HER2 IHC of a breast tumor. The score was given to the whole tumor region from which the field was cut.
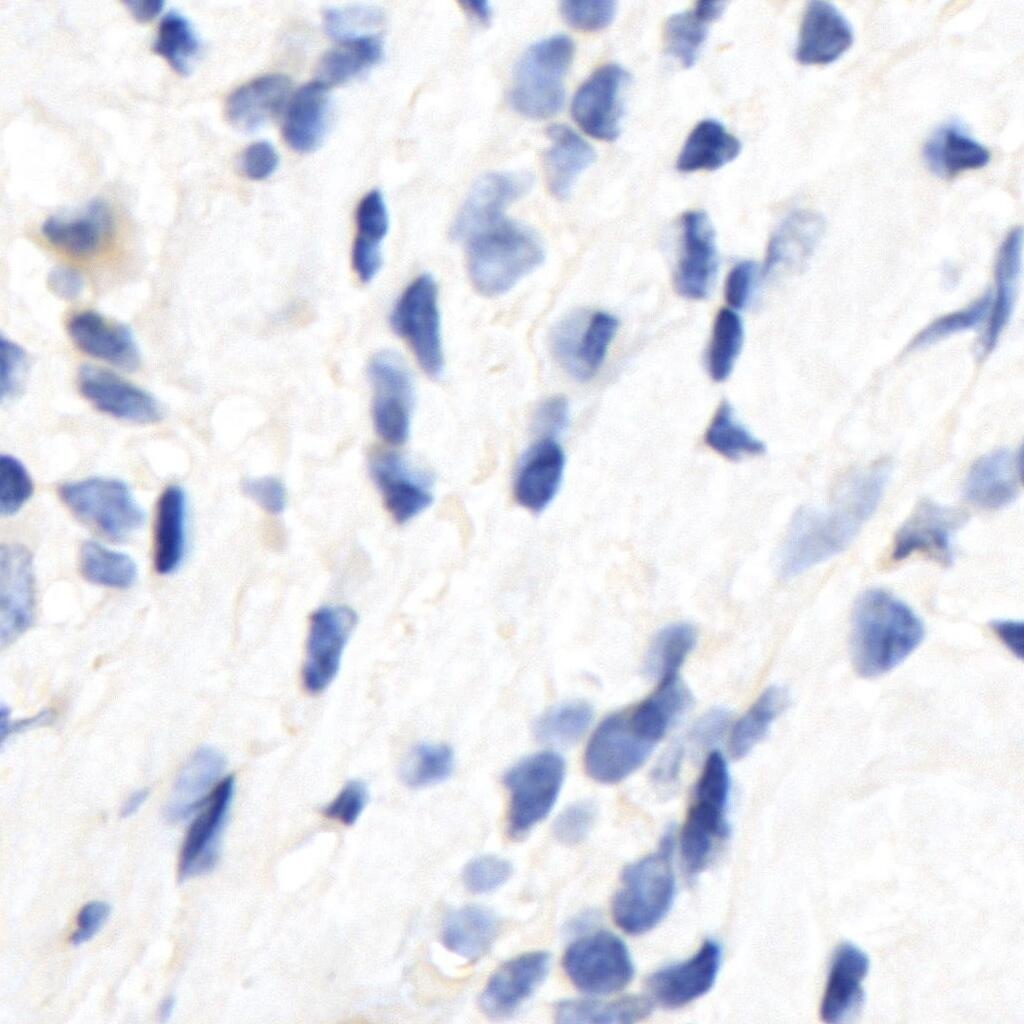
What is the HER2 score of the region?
IHC score of the tumor region: 0 (negative). A patient's HER2 score is read over the whole tumor, not one field.